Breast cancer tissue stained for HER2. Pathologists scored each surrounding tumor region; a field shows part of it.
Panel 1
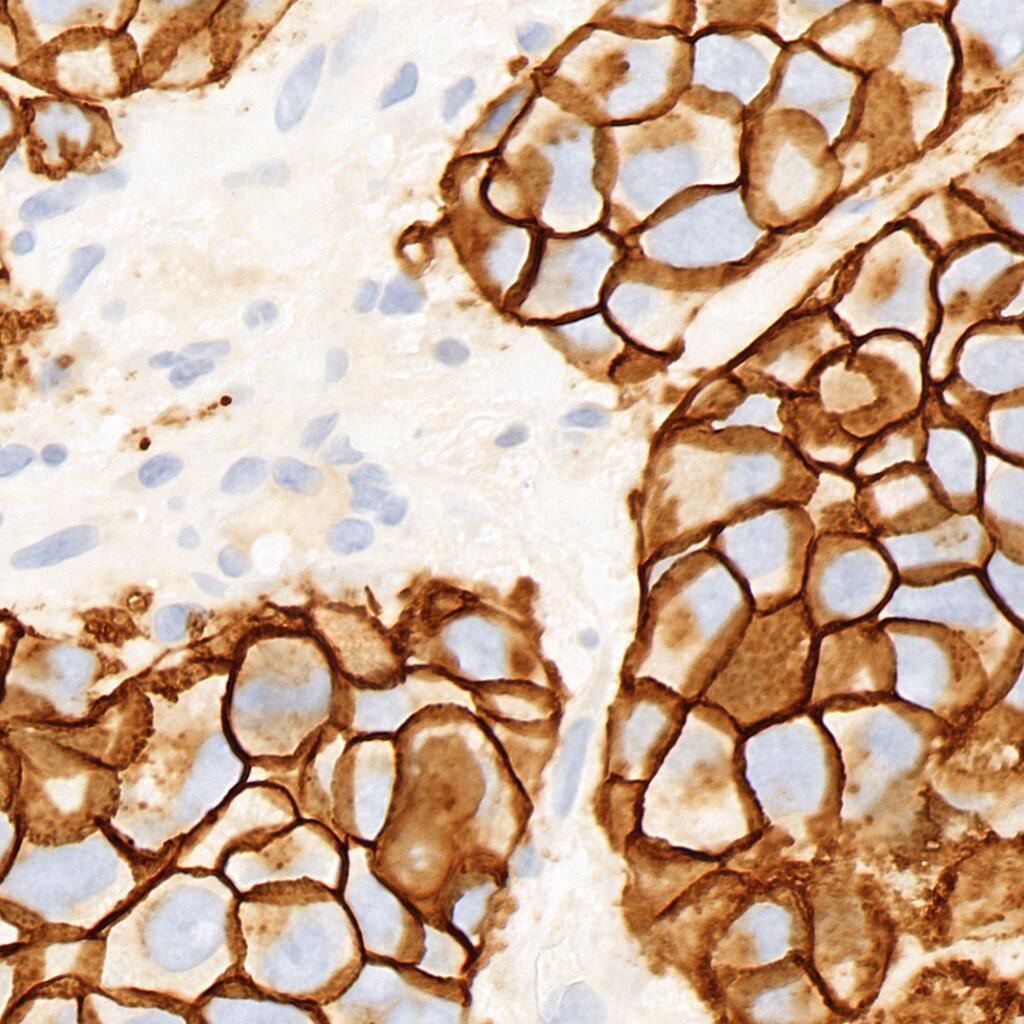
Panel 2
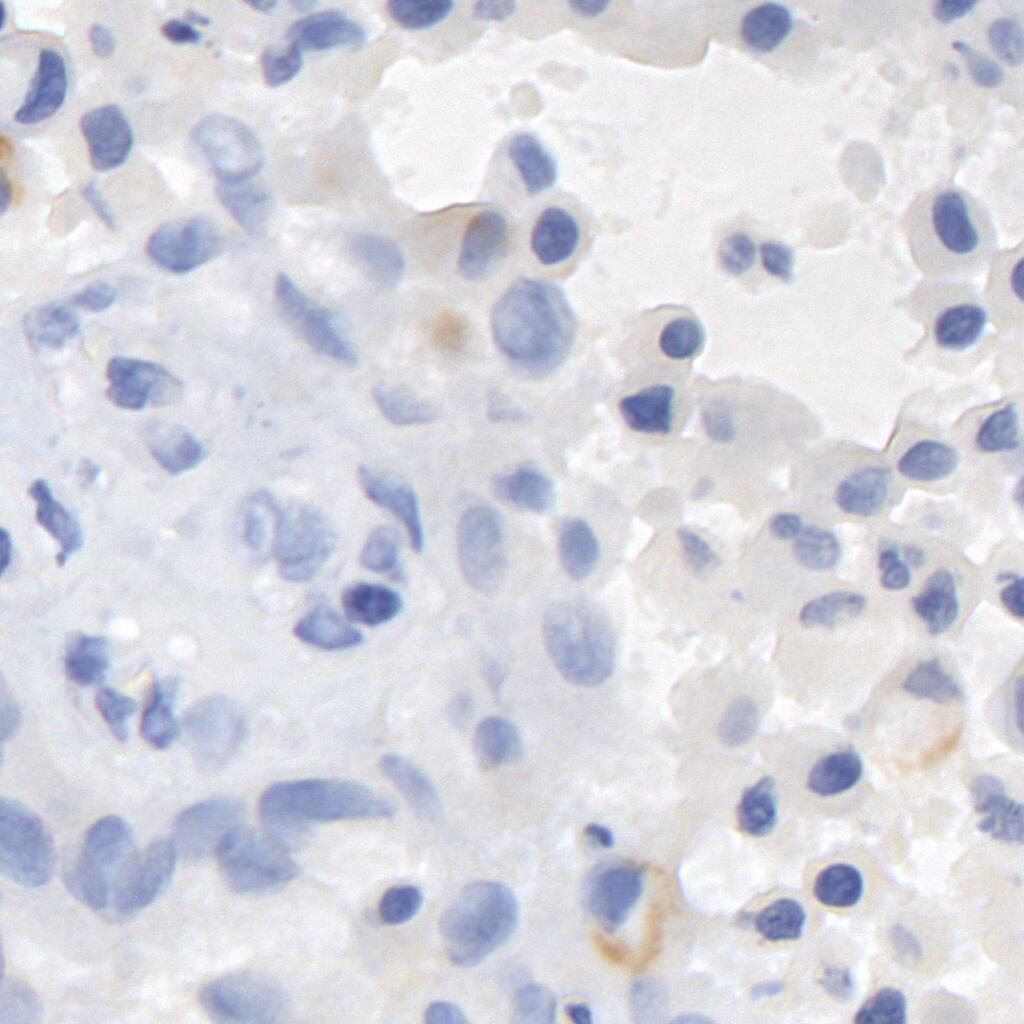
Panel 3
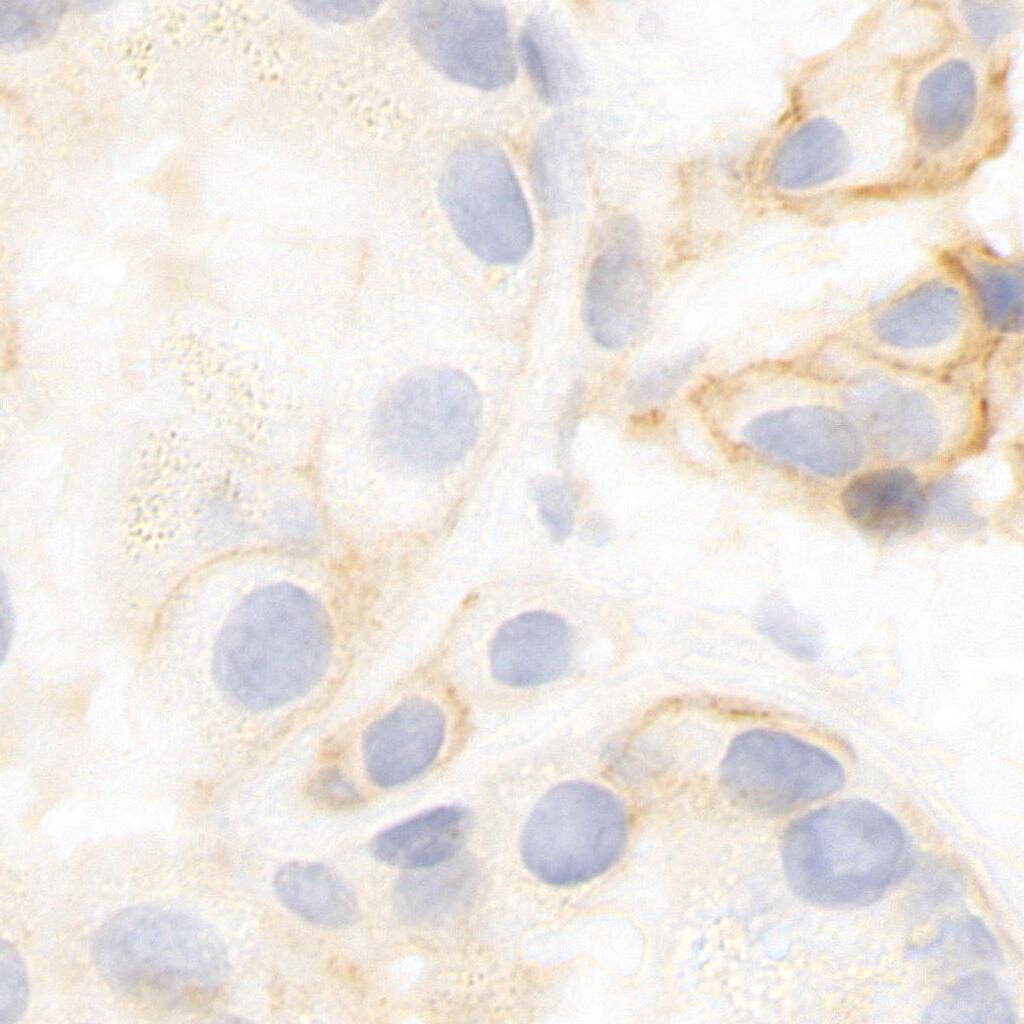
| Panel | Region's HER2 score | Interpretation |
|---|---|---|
| 1 | 3+ | positive |
| 2 | 0 | negative |
| 3 | 1+ | negative |